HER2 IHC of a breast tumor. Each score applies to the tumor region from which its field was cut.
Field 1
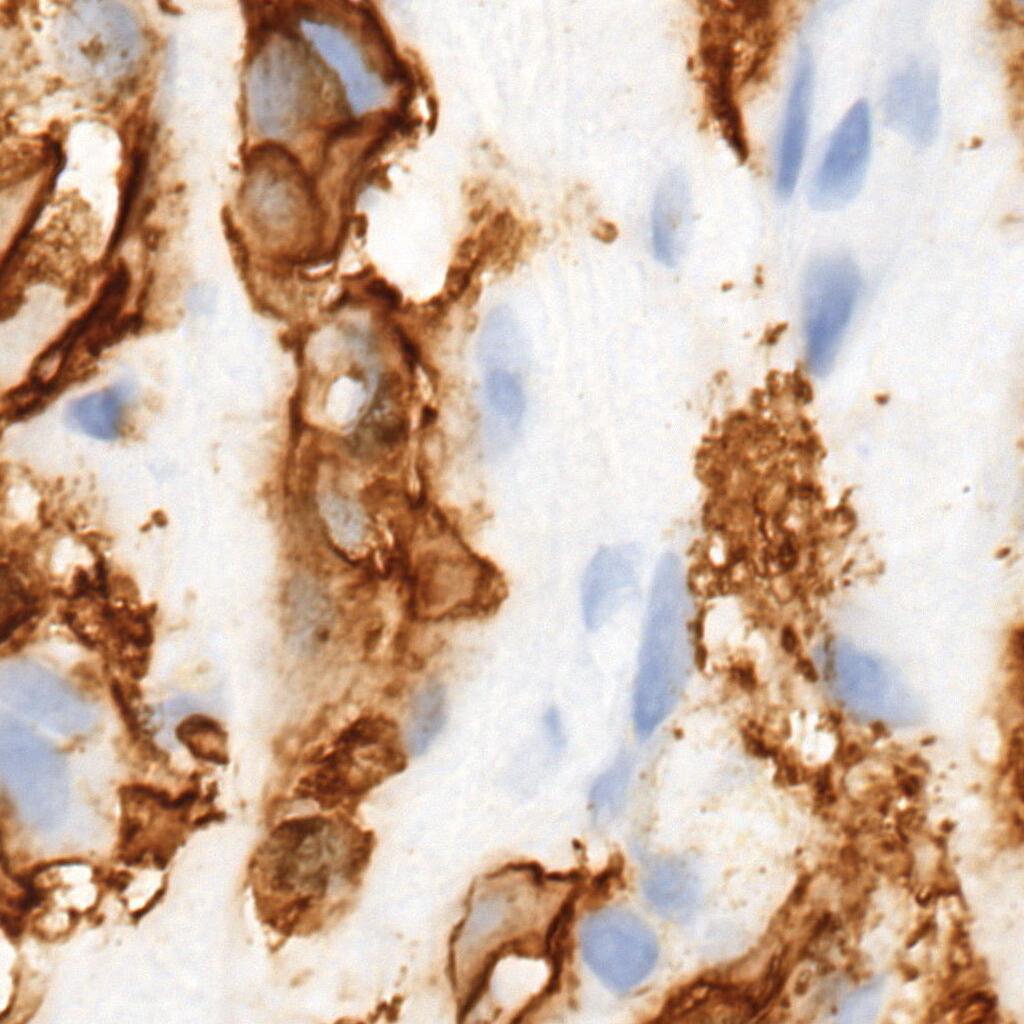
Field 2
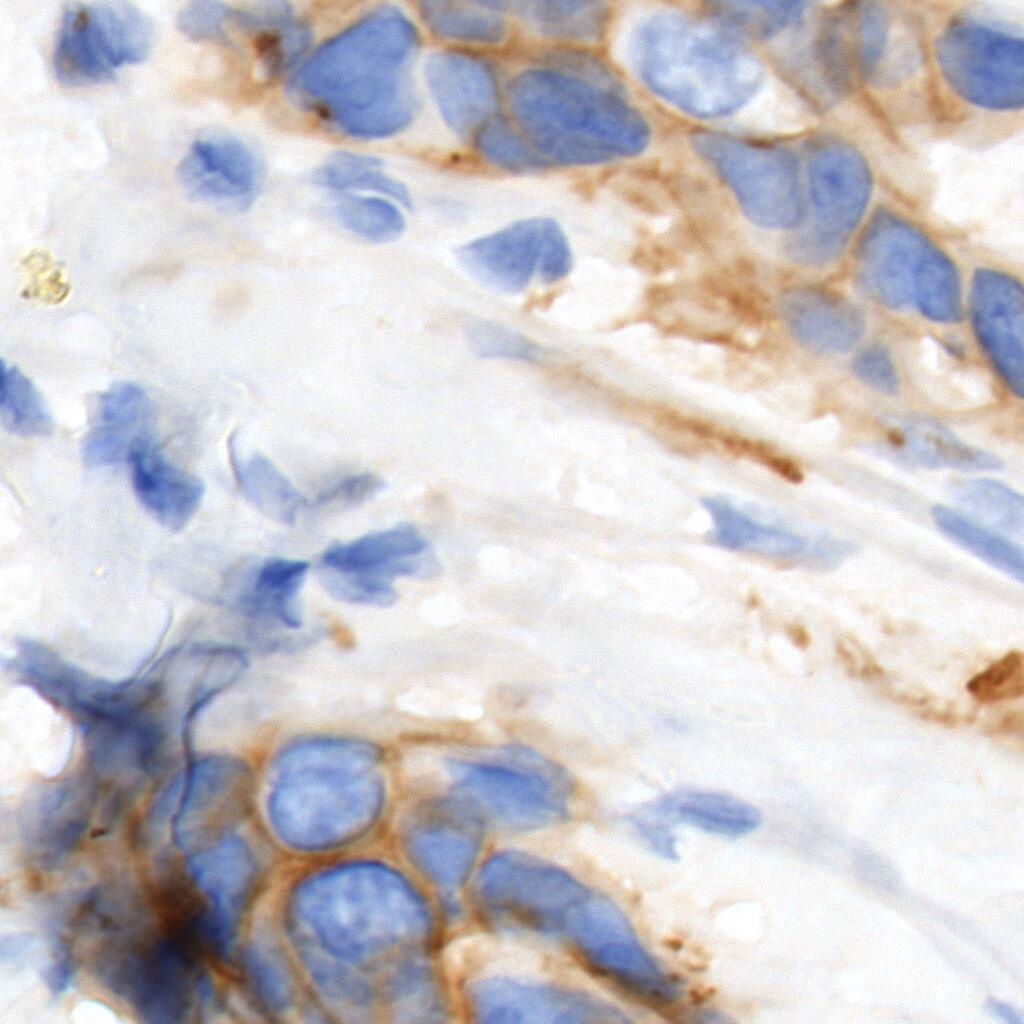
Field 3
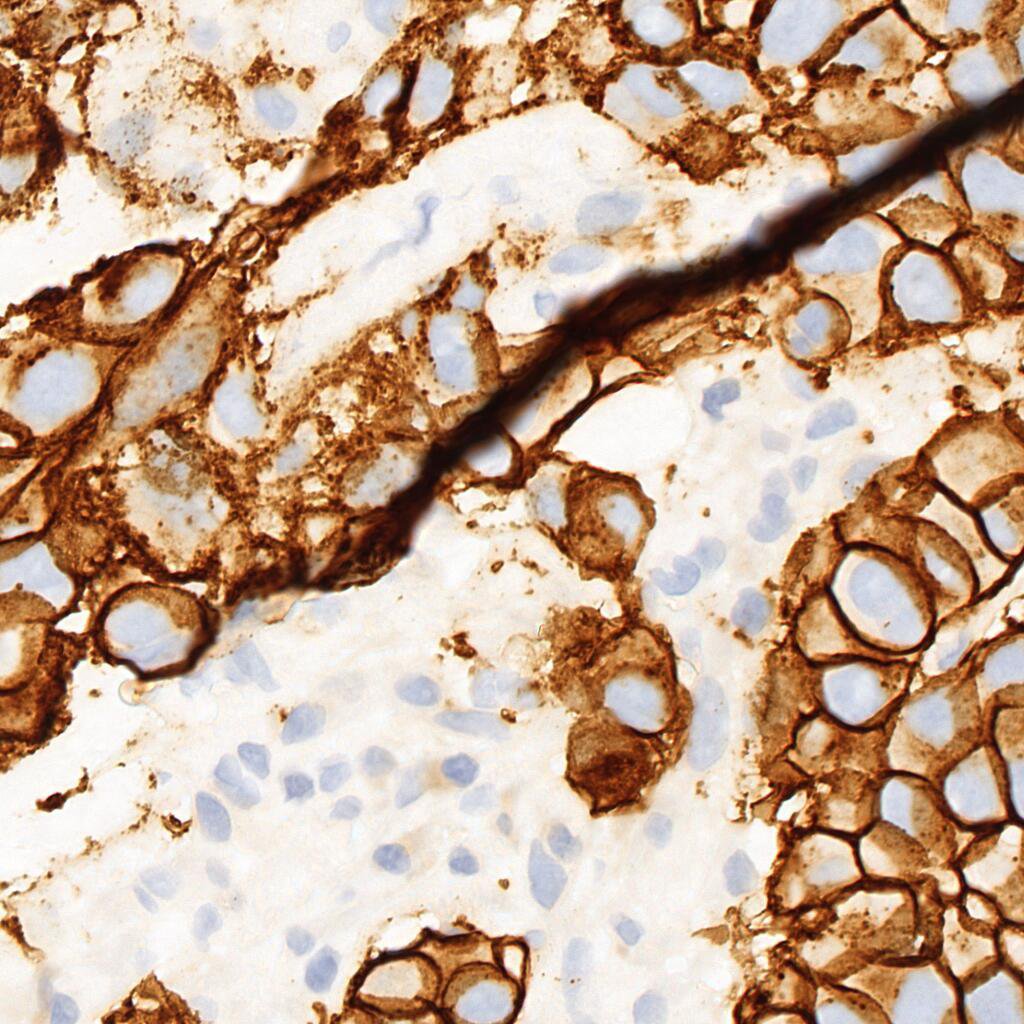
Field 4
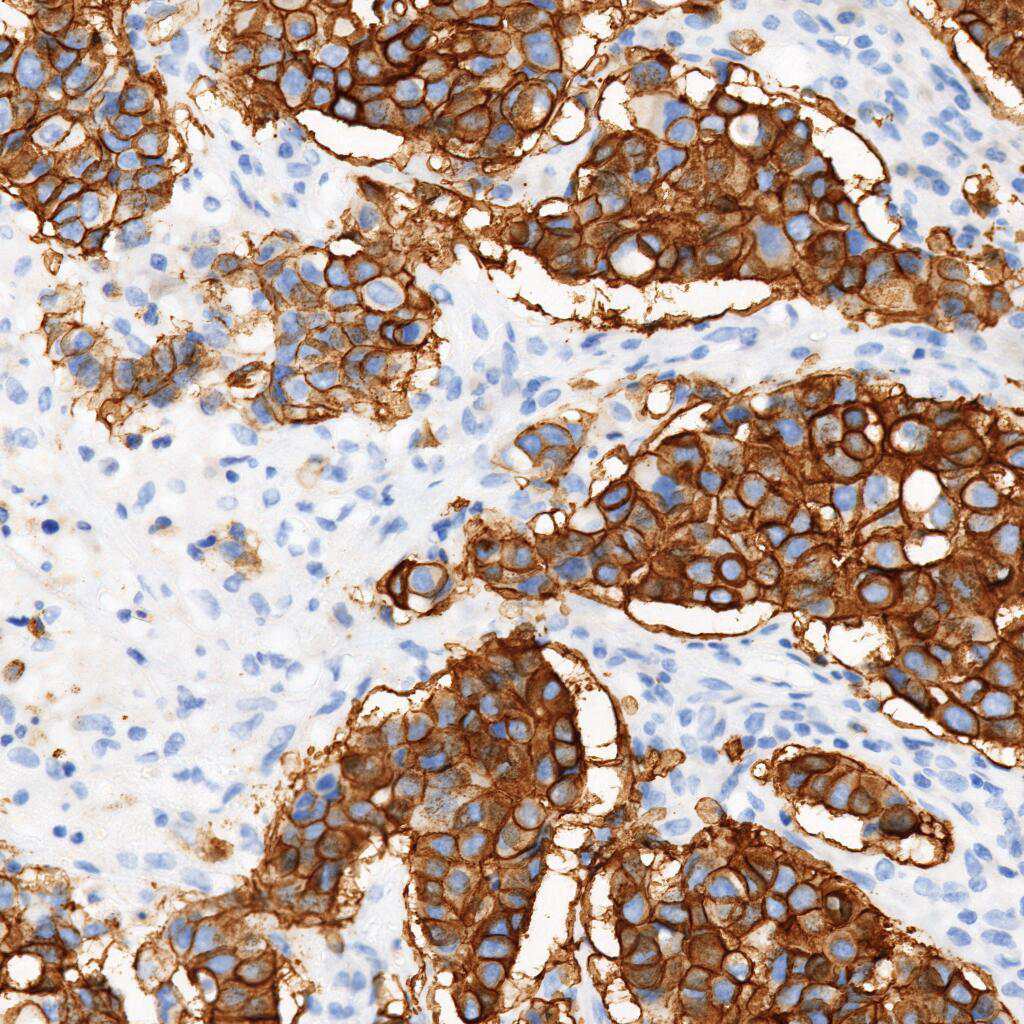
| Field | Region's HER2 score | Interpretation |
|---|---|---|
| 1 | 3+ | positive |
| 2 | 2+ | equivocal |
| 3 | 3+ | positive |
| 4 | 3+ | positive |